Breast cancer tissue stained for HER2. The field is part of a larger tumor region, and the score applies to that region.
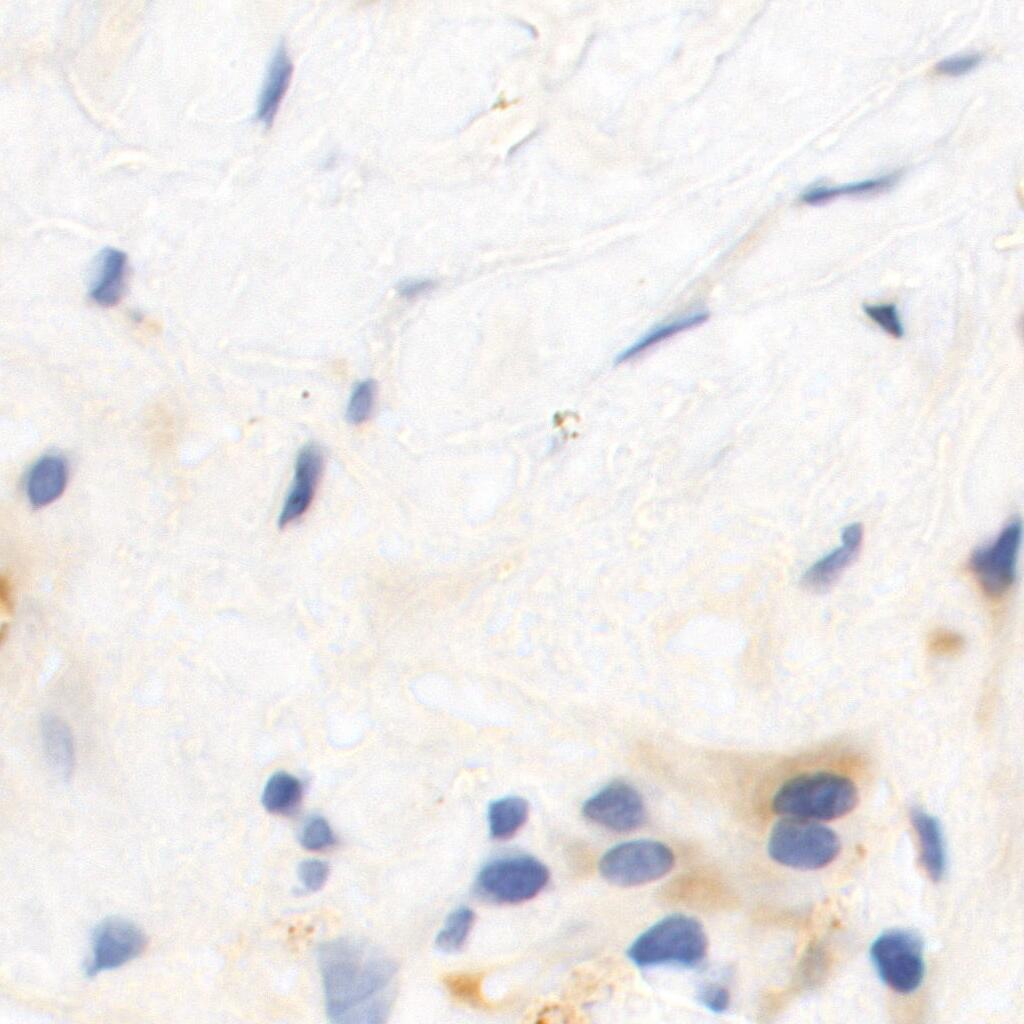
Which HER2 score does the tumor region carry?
Region's HER2 IHC score: 0, negative.